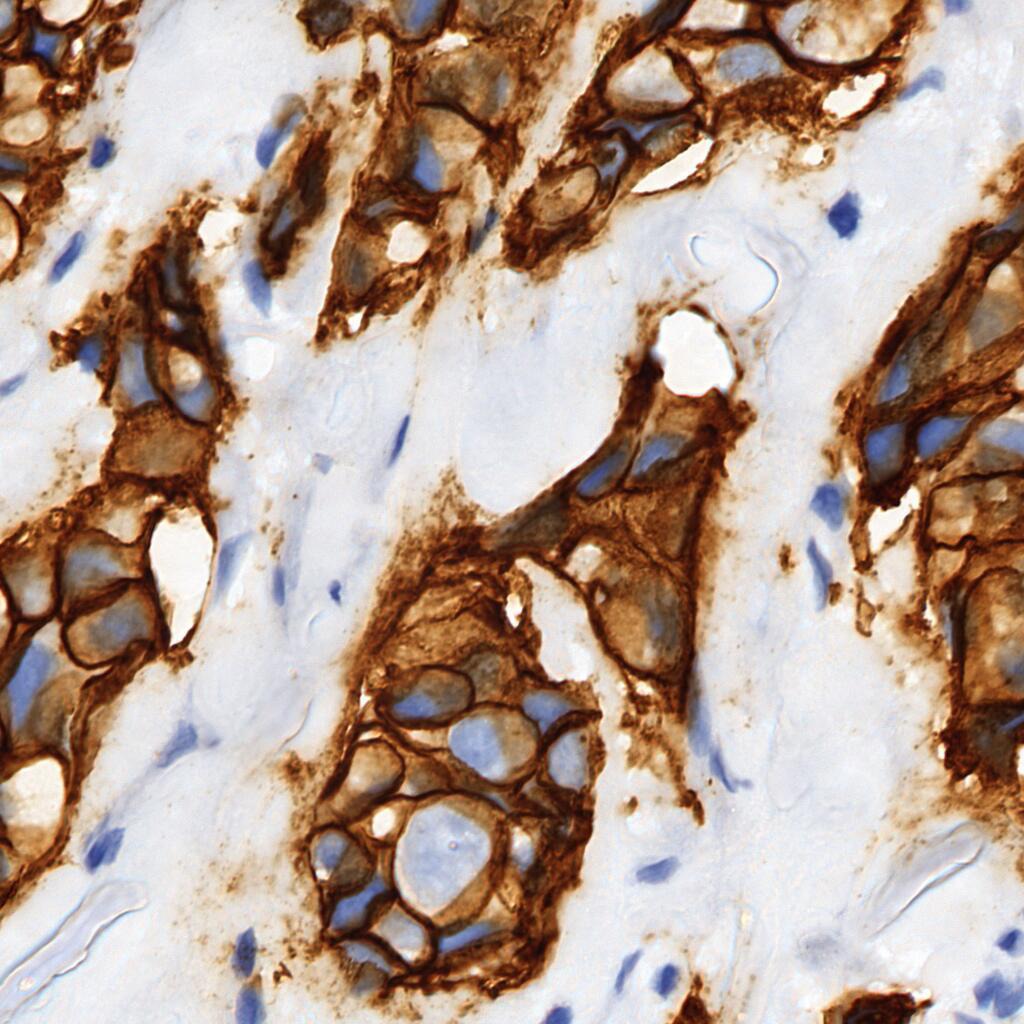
Immunostain for HER2 (ERBB2) on breast carcinoma, high-power view.
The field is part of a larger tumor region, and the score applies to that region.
IHC score of the tumor region: 3+, positive.